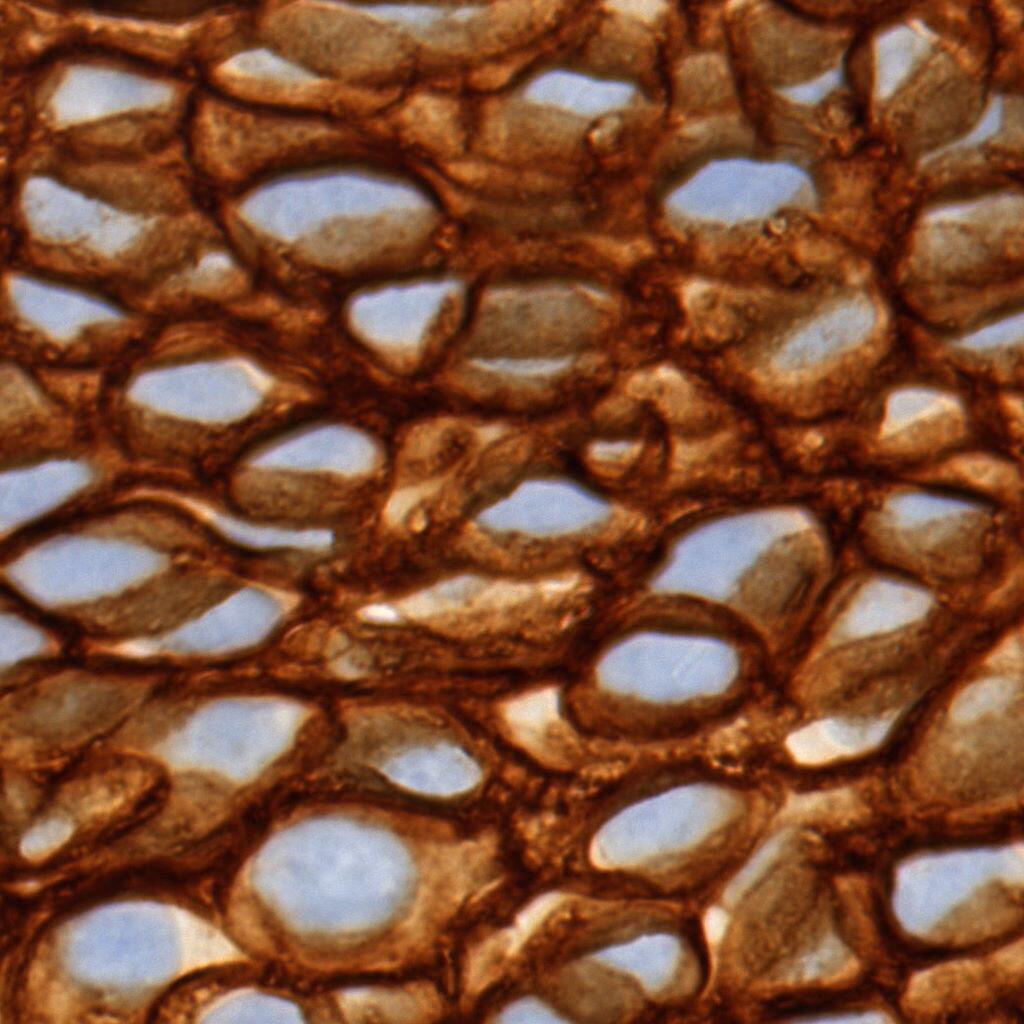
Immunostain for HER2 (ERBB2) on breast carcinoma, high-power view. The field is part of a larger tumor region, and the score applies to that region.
The region is positive for HER2 by immunohistochemistry (score 3+).